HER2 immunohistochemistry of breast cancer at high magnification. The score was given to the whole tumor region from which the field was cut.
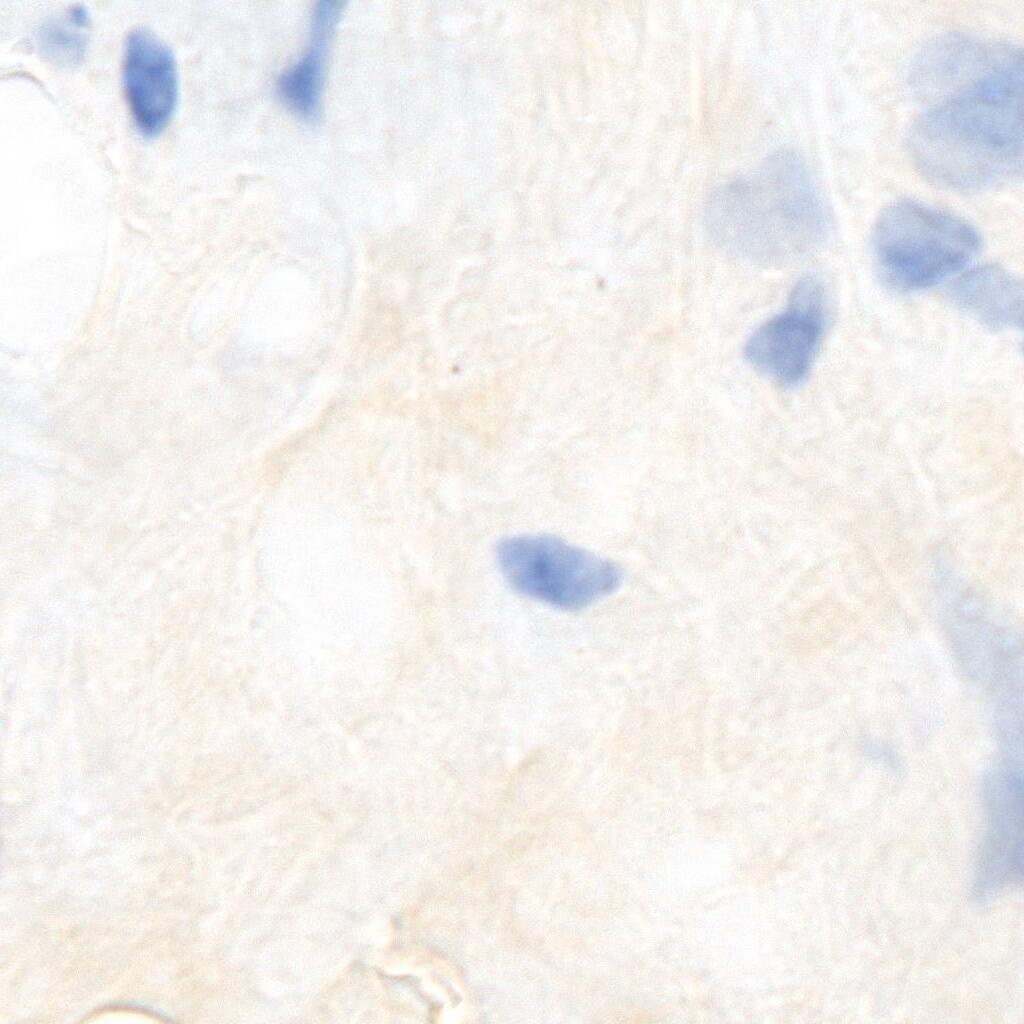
Region's HER2 IHC score: 0
Interpretation: negative